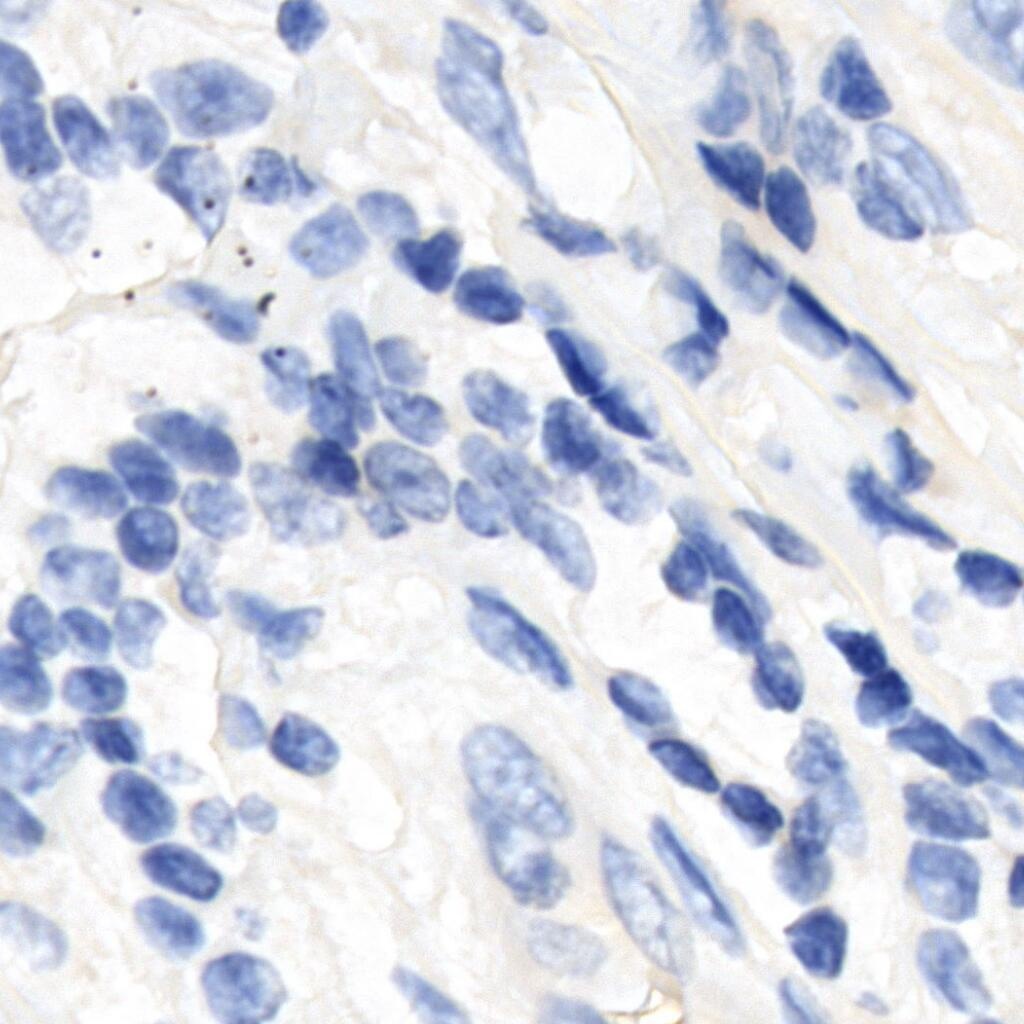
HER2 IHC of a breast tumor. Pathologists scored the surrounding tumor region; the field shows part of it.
The region scores 0, which is negative. A patient's HER2 score is read over the whole tumor, not one field.